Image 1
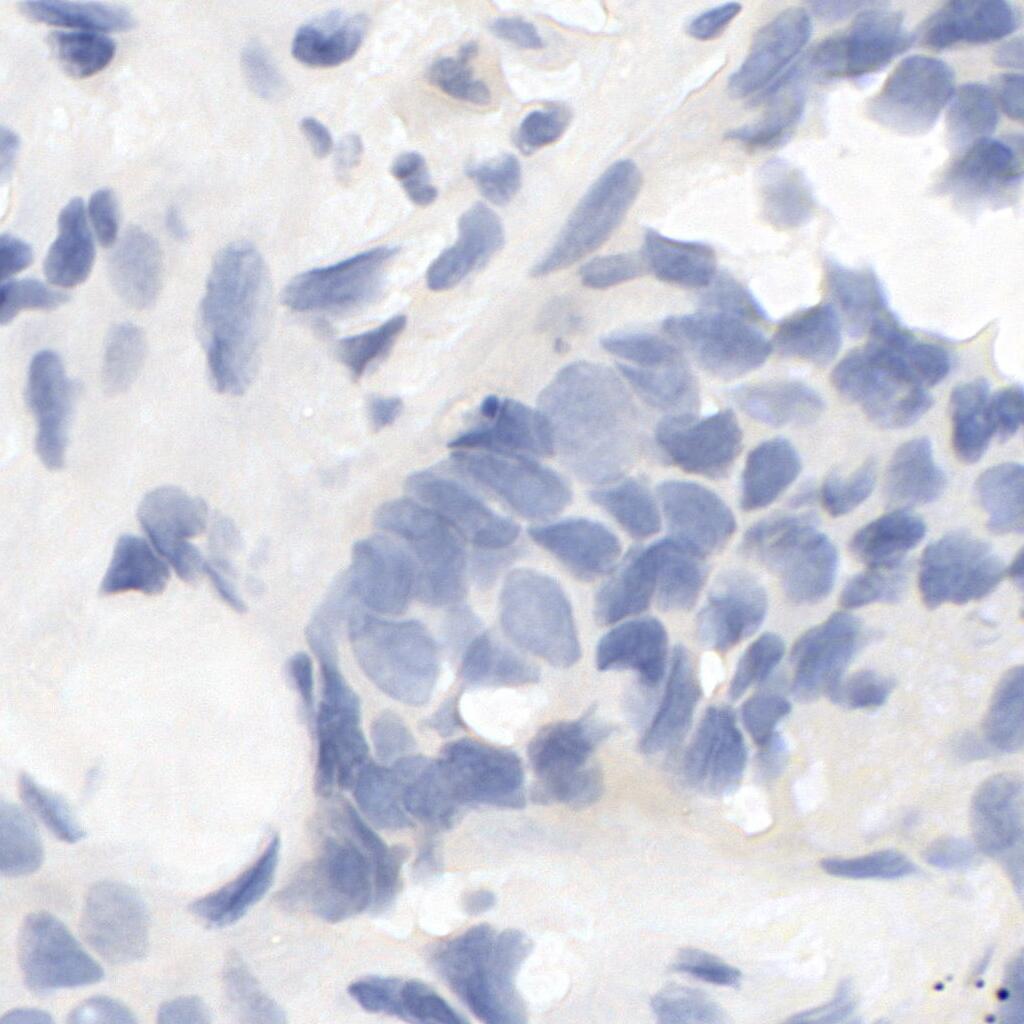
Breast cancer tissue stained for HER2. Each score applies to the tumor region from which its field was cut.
{"region_her2_ihc_score": "0", "interpretation": "negative"}
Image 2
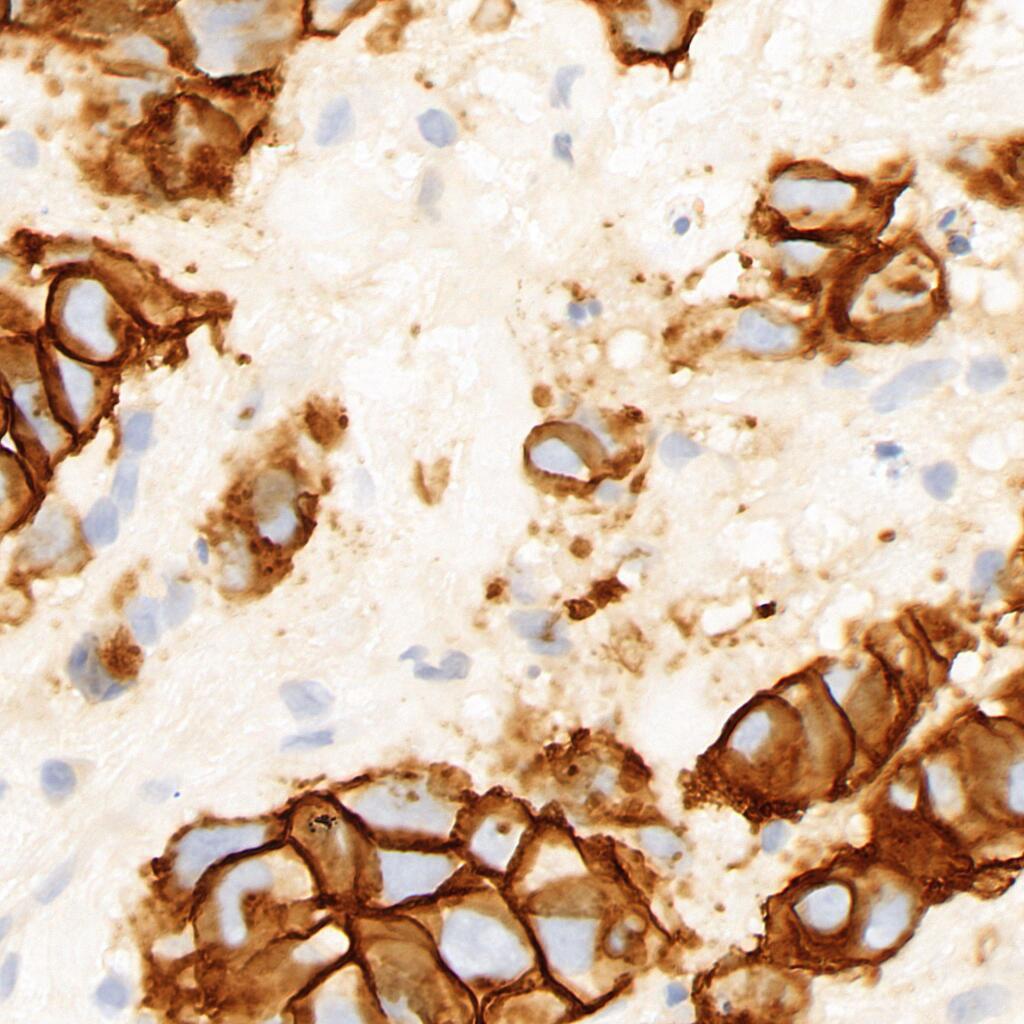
{"region_her2_ihc_score": "3+", "interpretation": "positive"}
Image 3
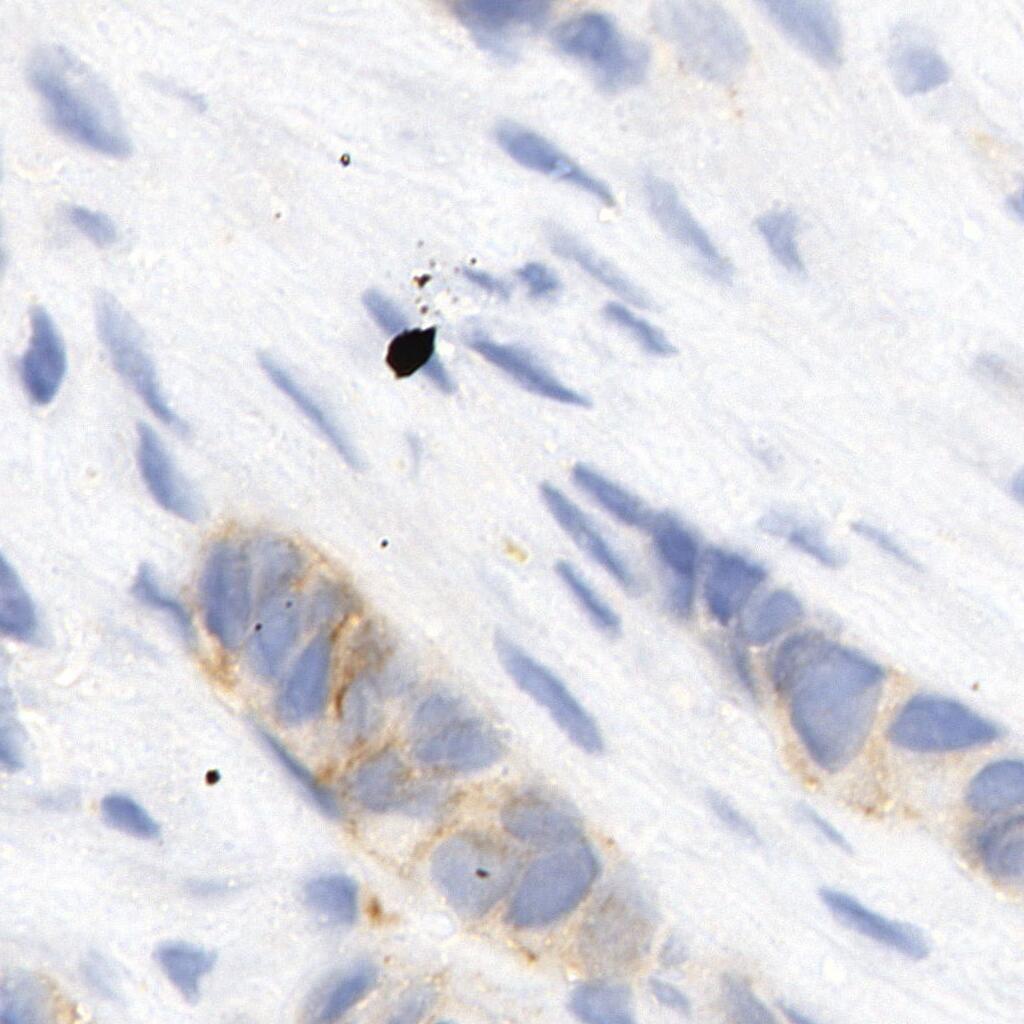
{"region_her2_ihc_score": "1+", "interpretation": "negative"}